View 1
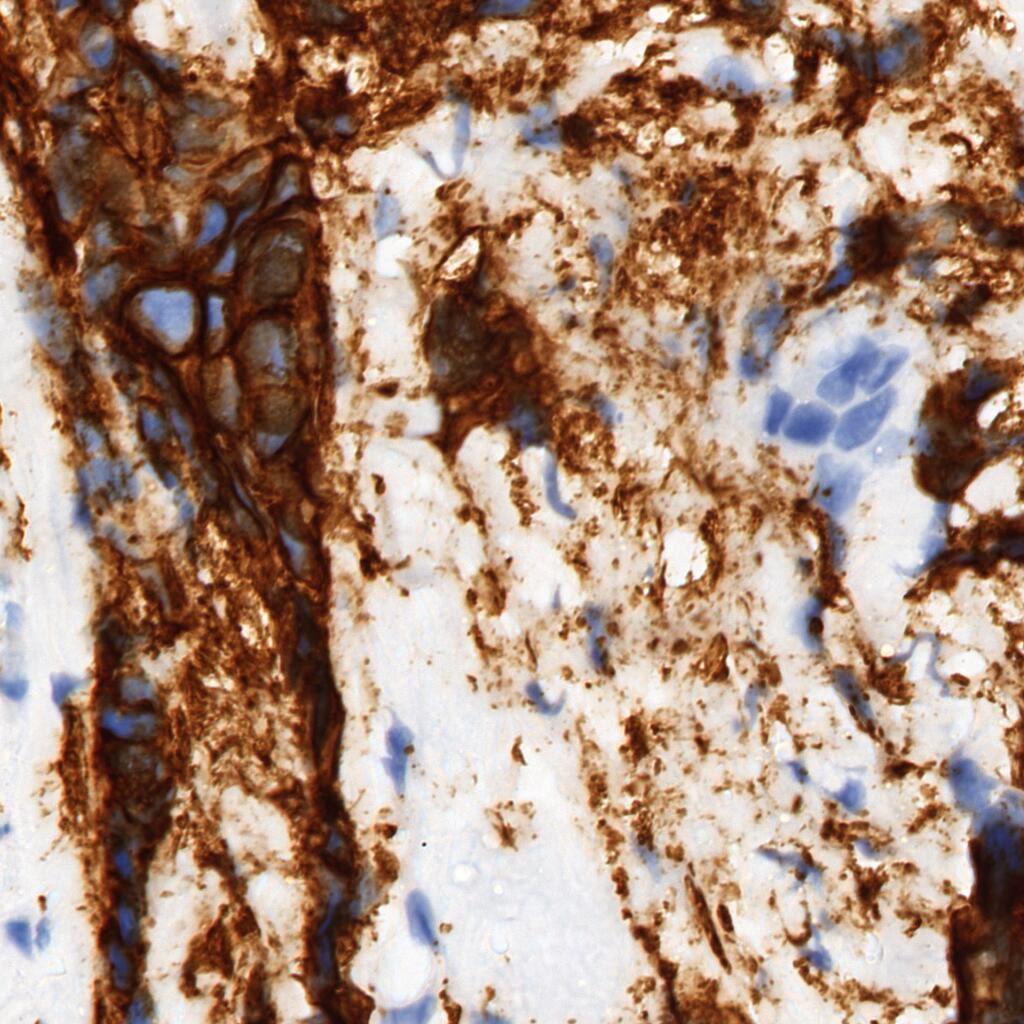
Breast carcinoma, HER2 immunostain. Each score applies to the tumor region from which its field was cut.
HER2 score of the region: 3+ (positive).
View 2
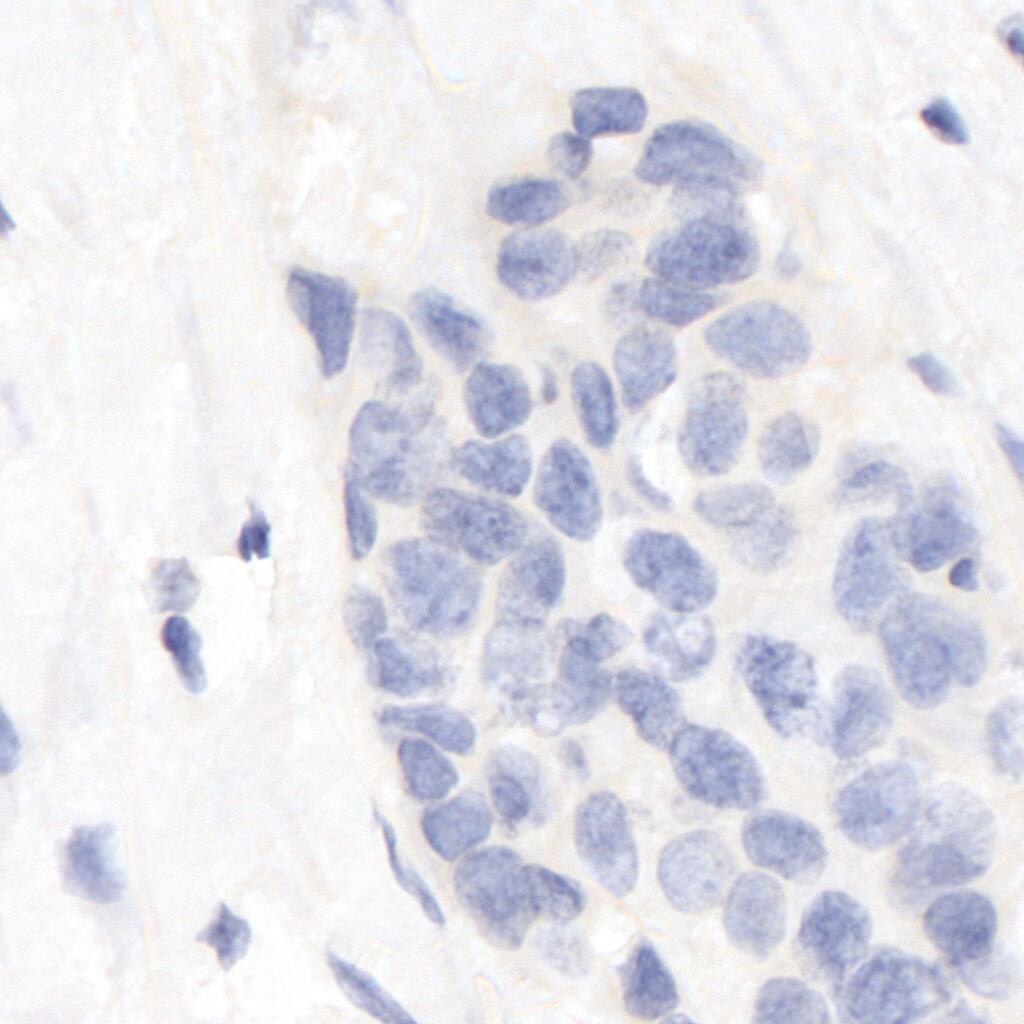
The region is negative for HER2 by immunohistochemistry (score 0).
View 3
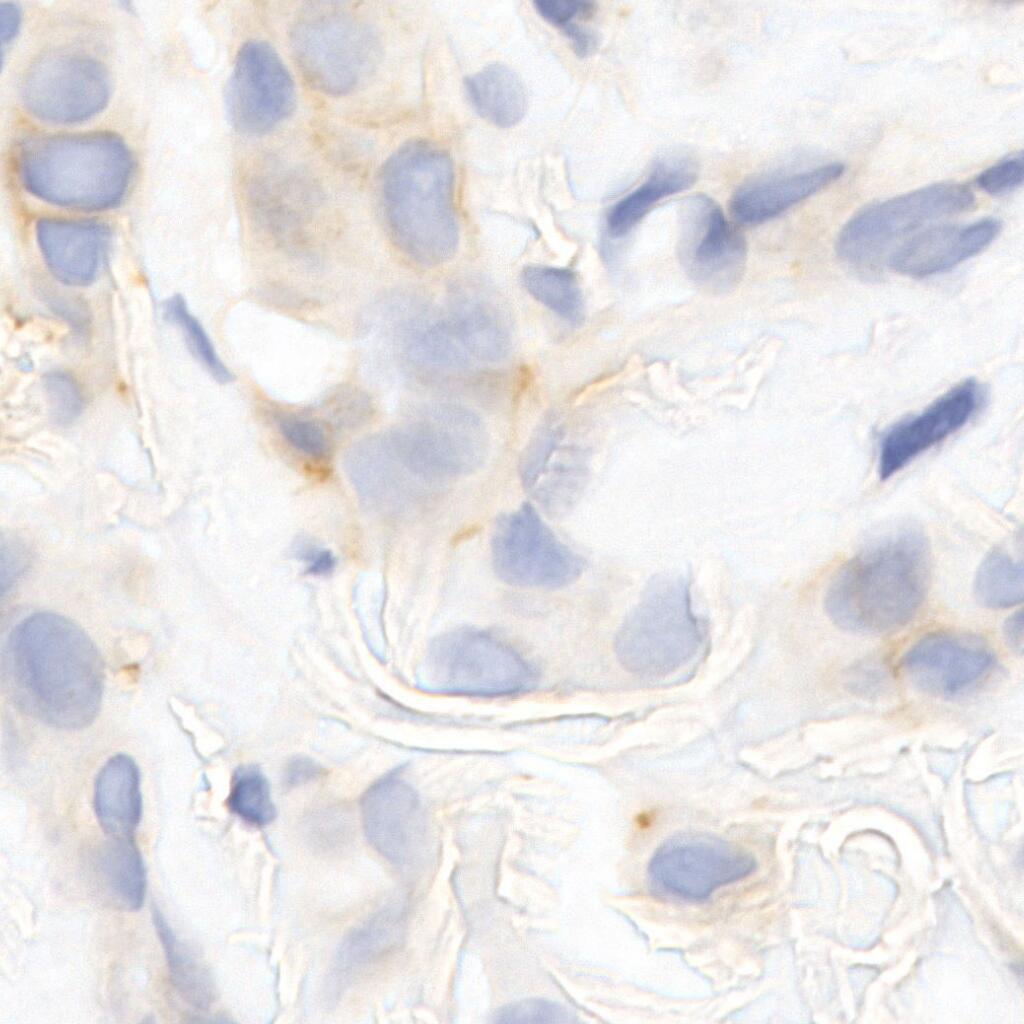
HER2 score of the region: 1+, negative.
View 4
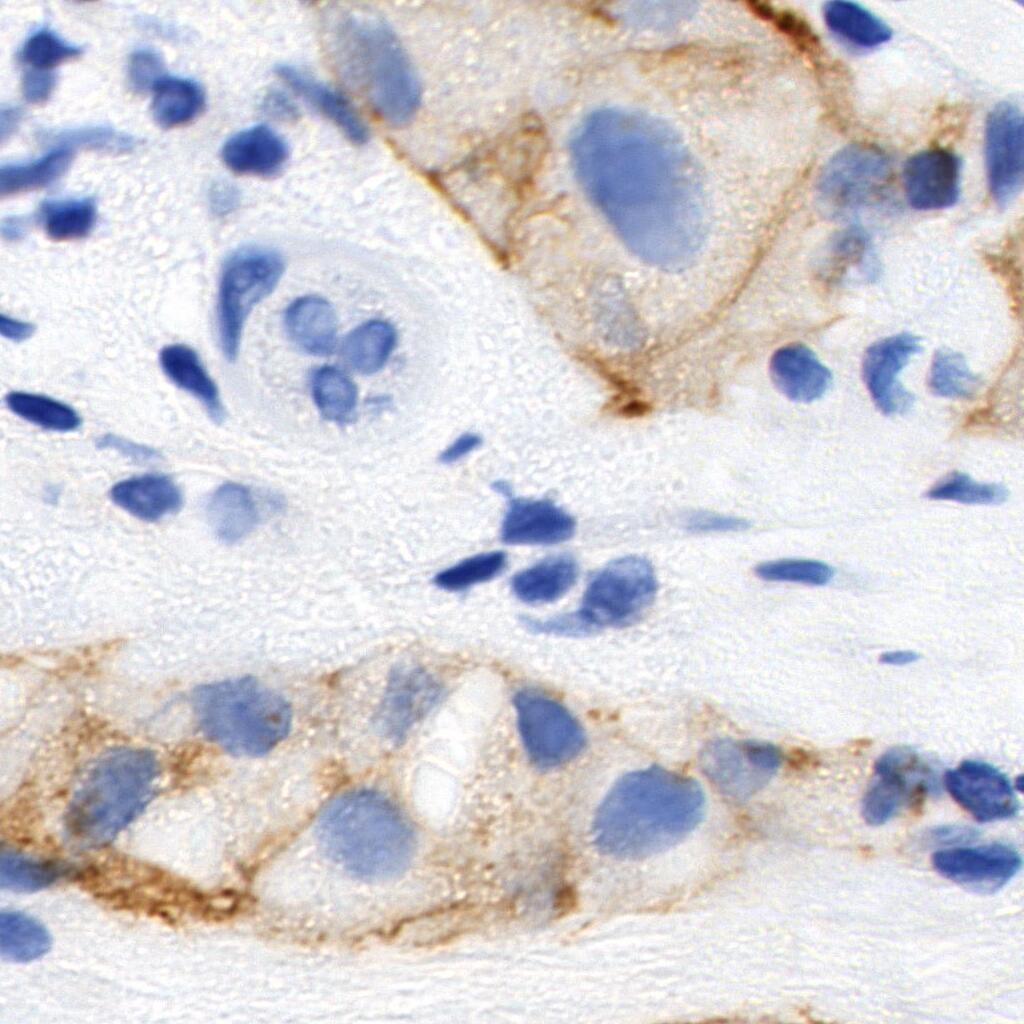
The region scores 2+, which is equivocal.